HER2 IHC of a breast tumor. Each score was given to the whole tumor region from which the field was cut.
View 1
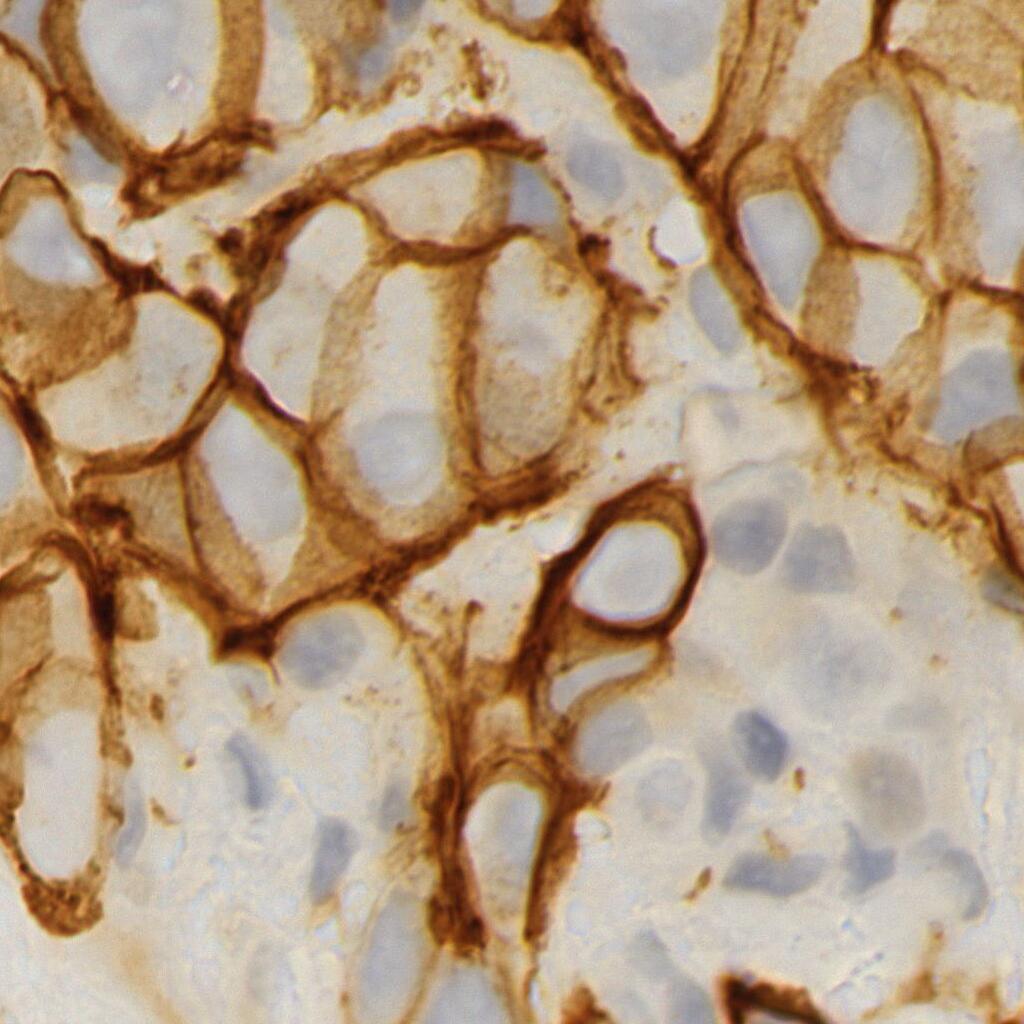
IHC score of the tumor region: 3+, positive.
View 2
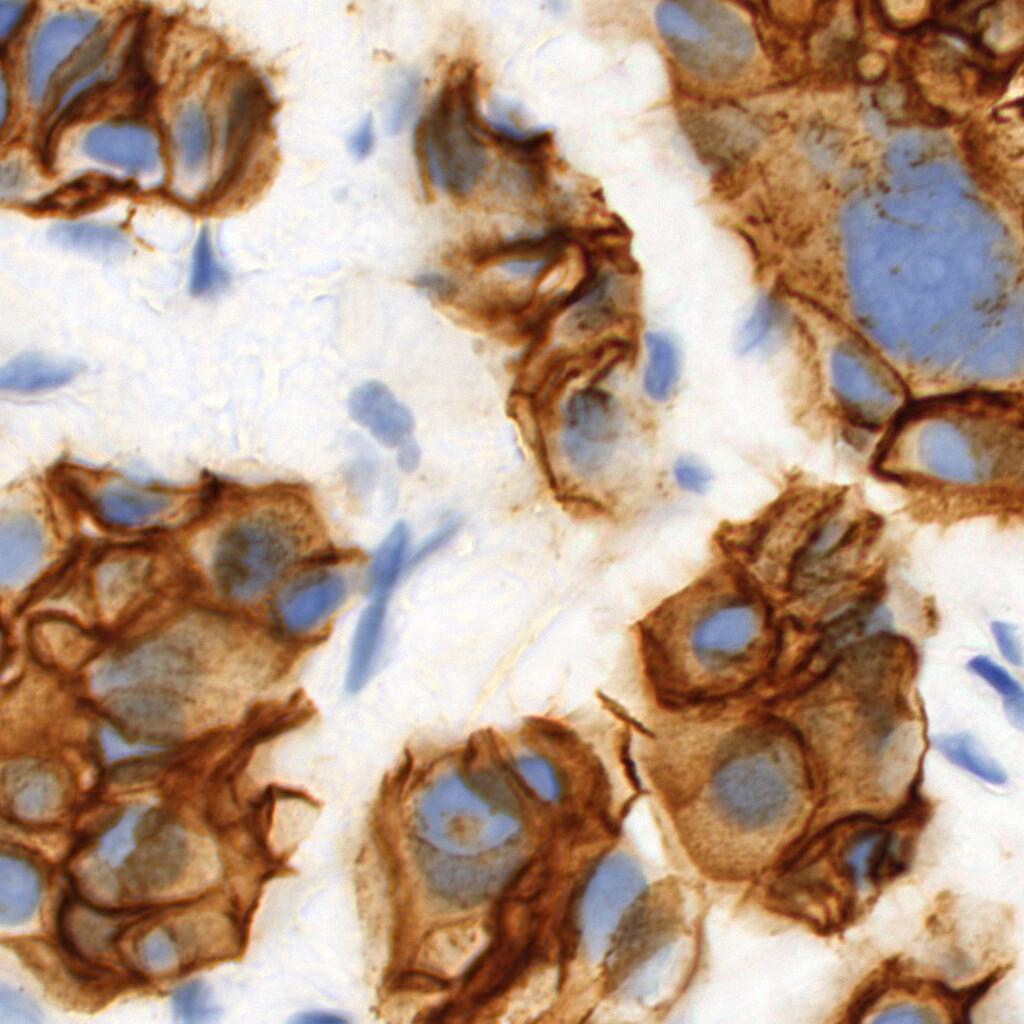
The region is positive for HER2 by immunohistochemistry (score 3+).